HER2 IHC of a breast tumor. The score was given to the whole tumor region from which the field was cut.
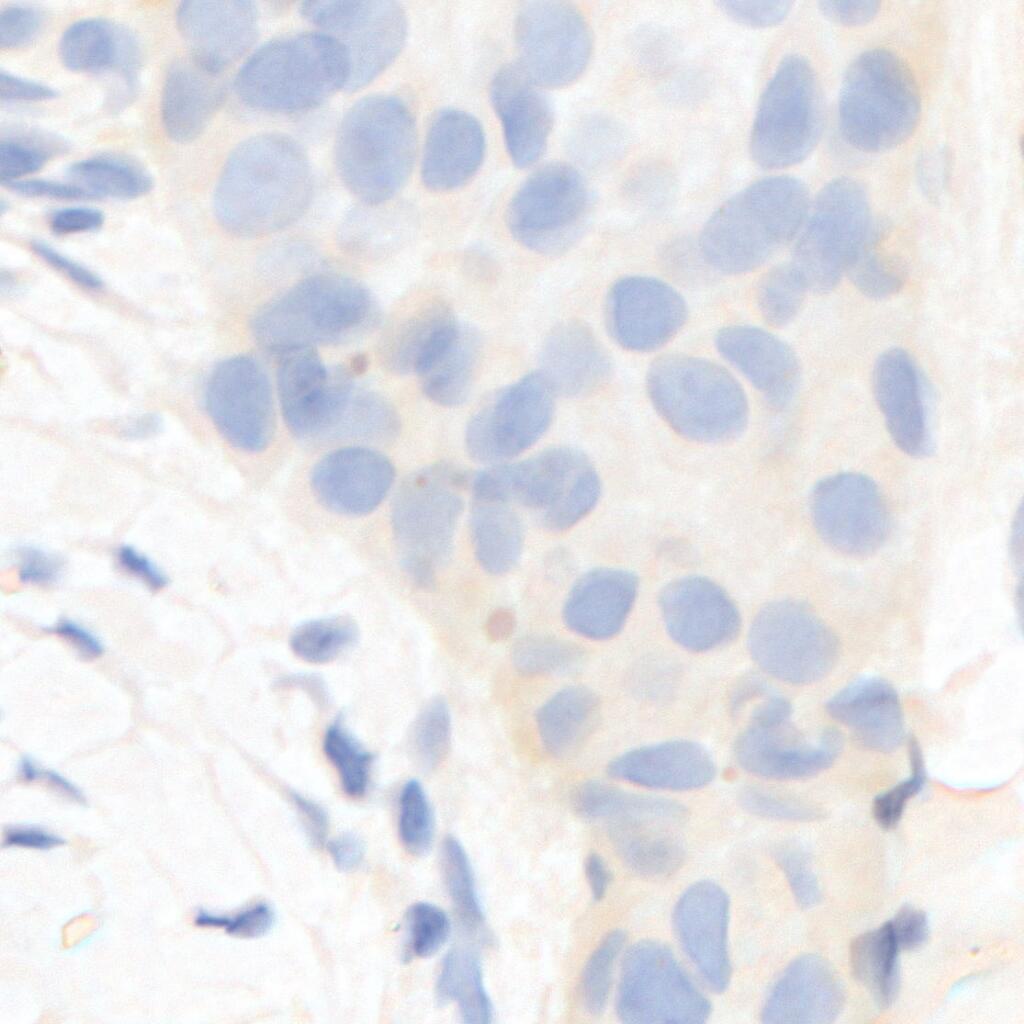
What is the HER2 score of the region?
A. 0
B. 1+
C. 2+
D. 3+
A. 0